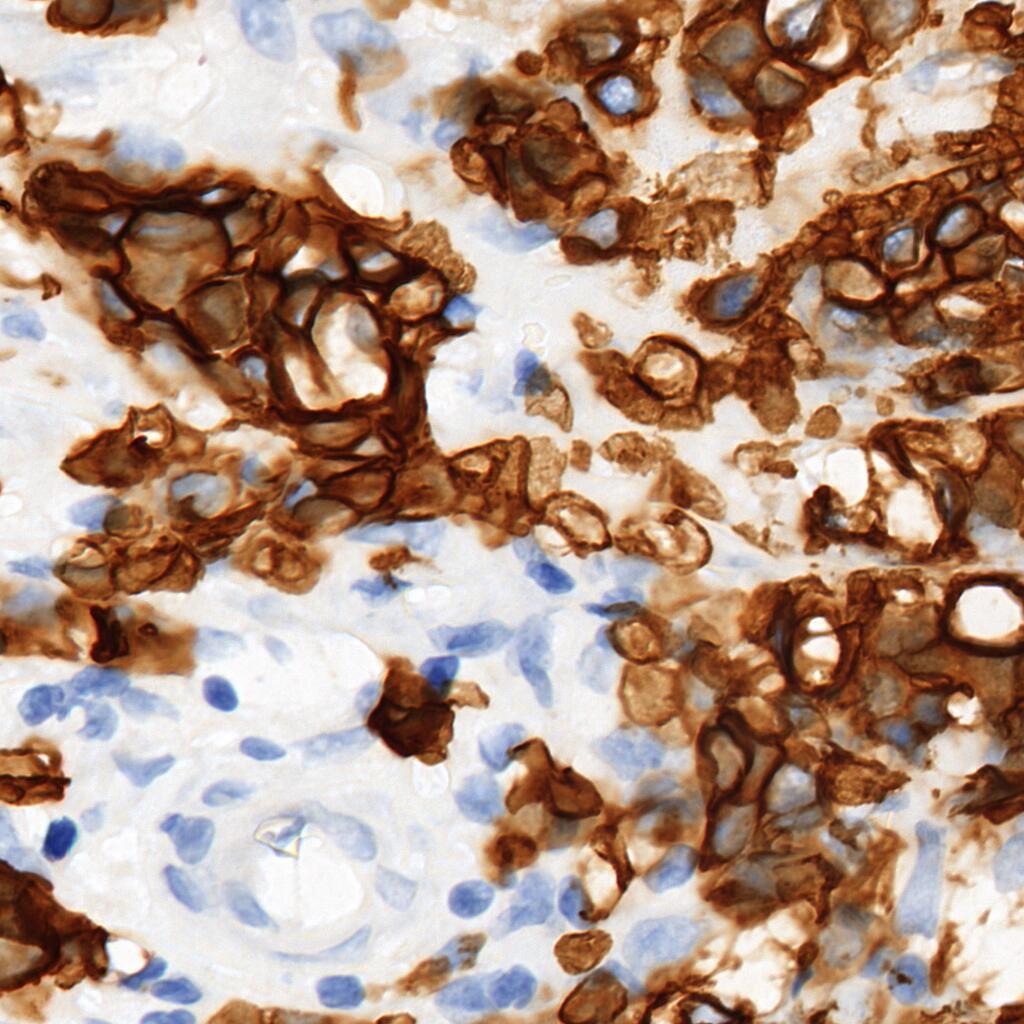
Breast cancer tissue stained for HER2.
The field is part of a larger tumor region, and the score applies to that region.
HER2 score of the region: 3+
Interpretation: positive